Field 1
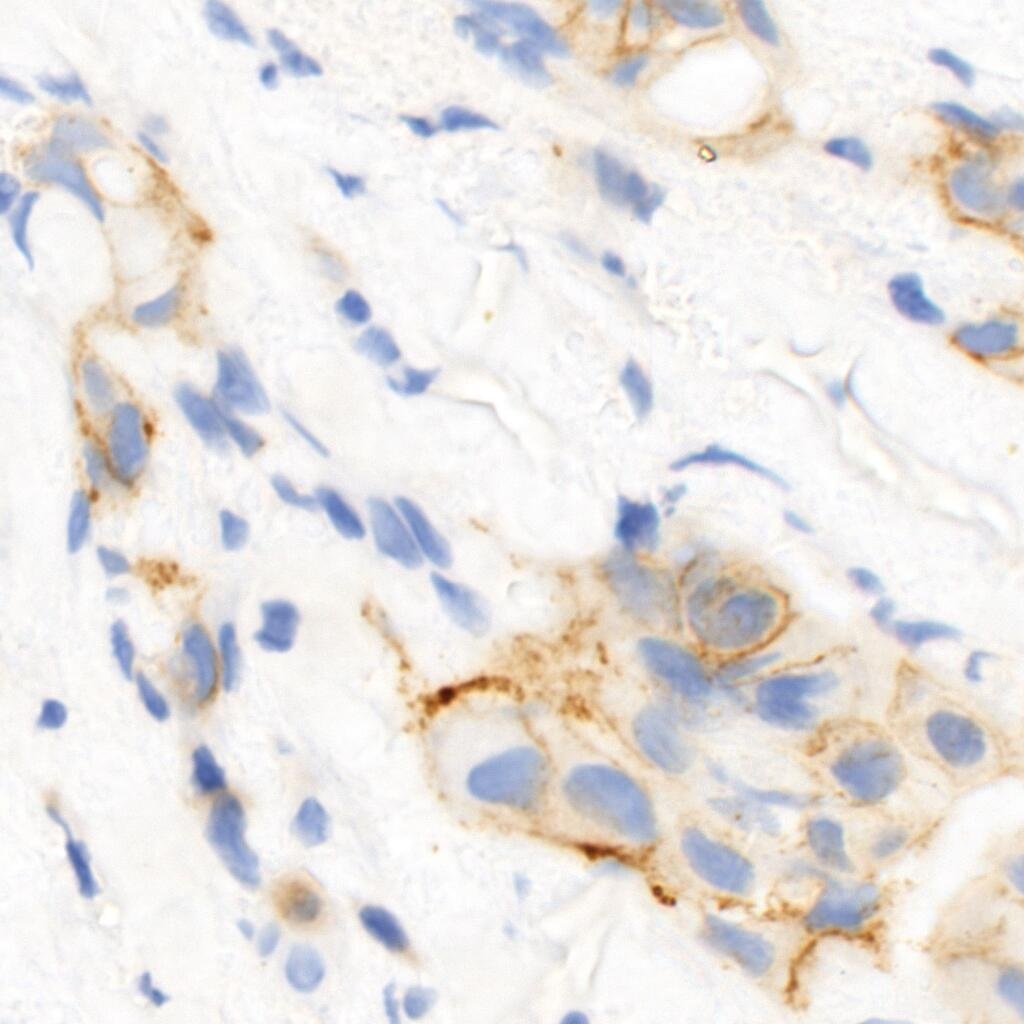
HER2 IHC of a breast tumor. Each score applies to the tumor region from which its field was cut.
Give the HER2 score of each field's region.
HER2 score of the region: 2+, equivocal. This score means weak to moderate circumferential membrane staining in over 10% of tumor cells.
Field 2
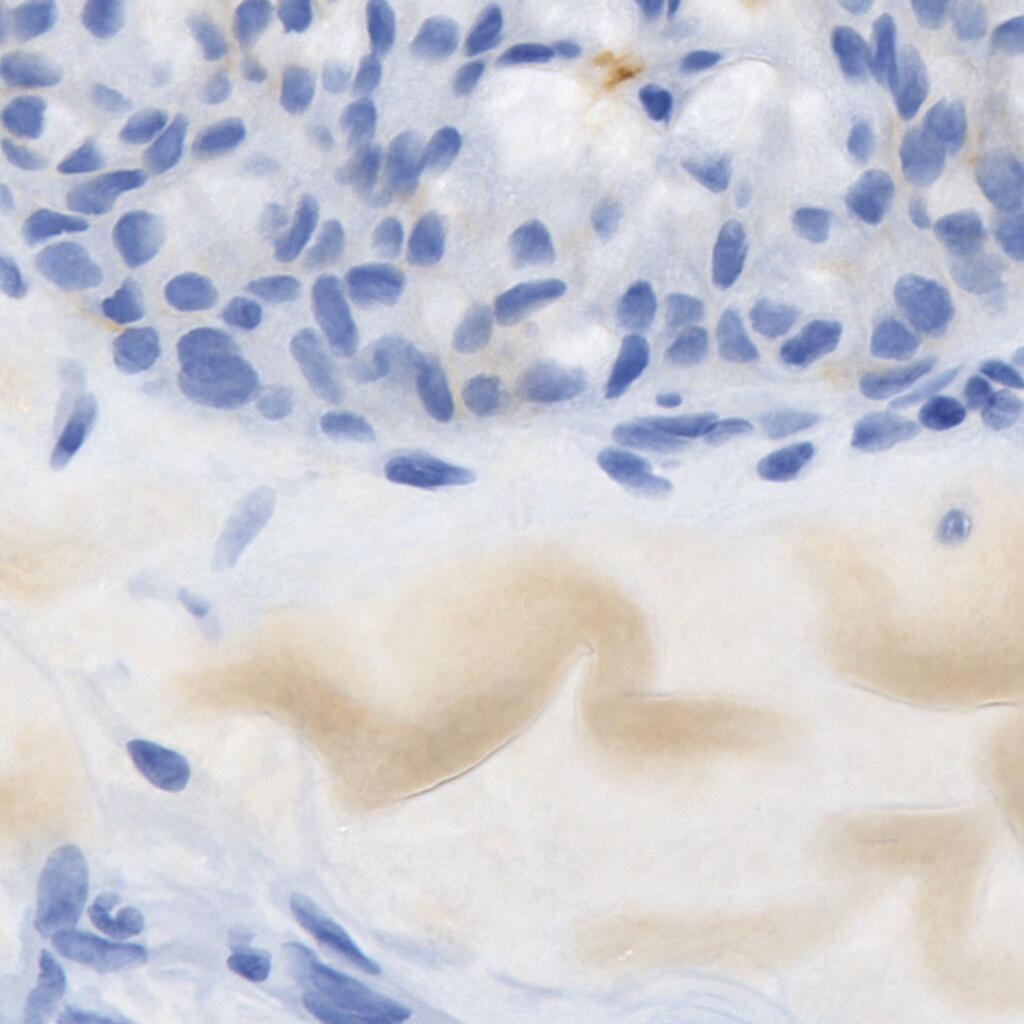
HER2 score of the region: 0 (negative).
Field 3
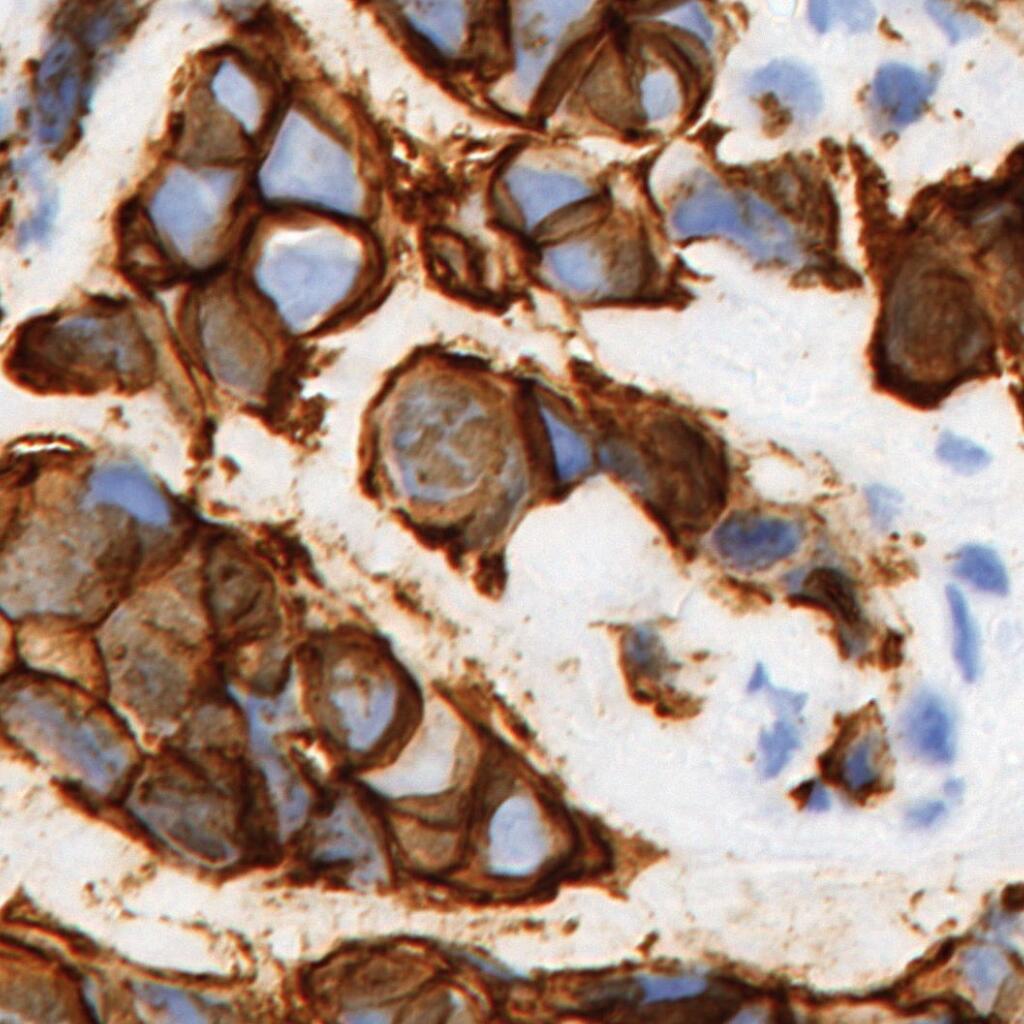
Region's HER2 IHC score: 3+, positive. This score means strong, complete circumferential membrane staining in more than 10% of tumor cells.